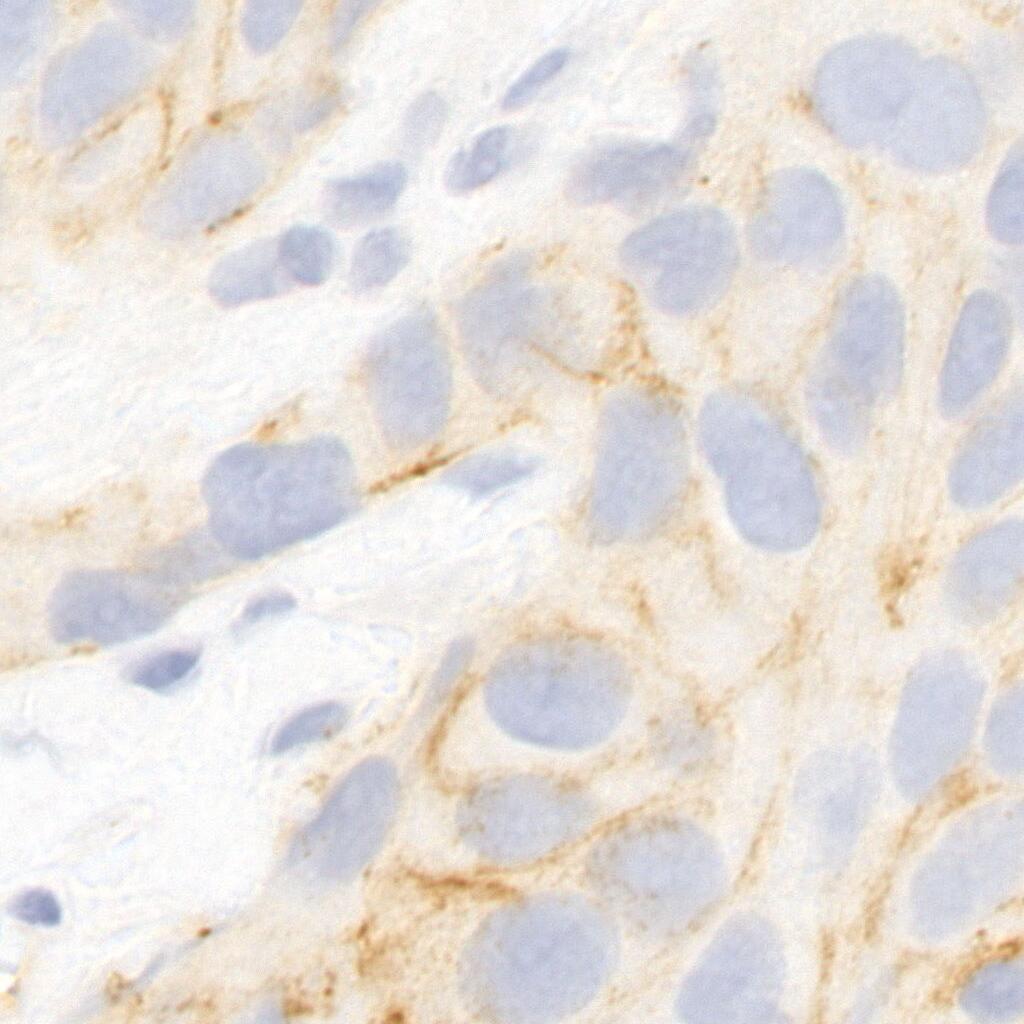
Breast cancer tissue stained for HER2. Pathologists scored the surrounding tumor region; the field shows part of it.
IHC score of the tumor region: 1+, negative. This score means faint or weak, incomplete membrane staining. One field does not decide a patient's score, which is read over all tumor cells in the specimen.